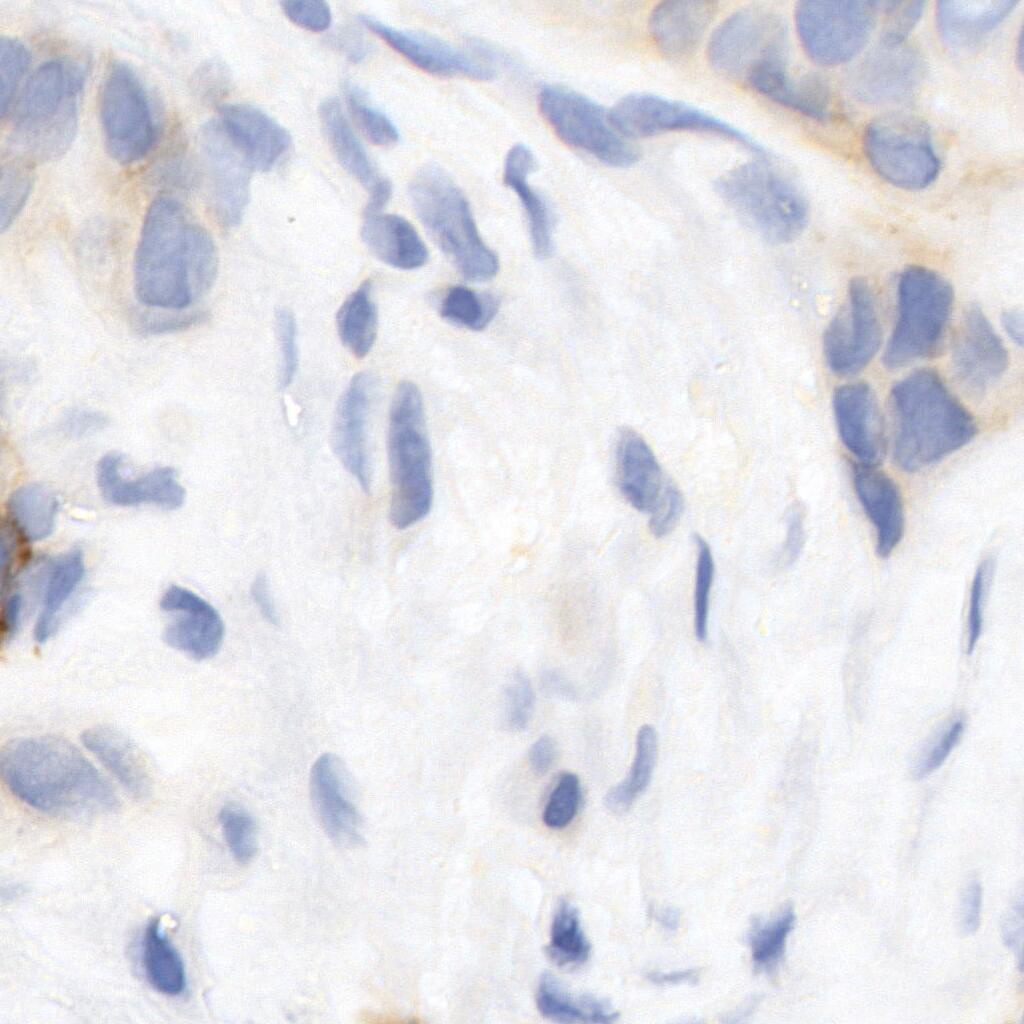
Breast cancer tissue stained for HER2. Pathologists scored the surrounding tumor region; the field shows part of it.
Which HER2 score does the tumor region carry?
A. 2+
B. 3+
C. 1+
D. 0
C. 1+